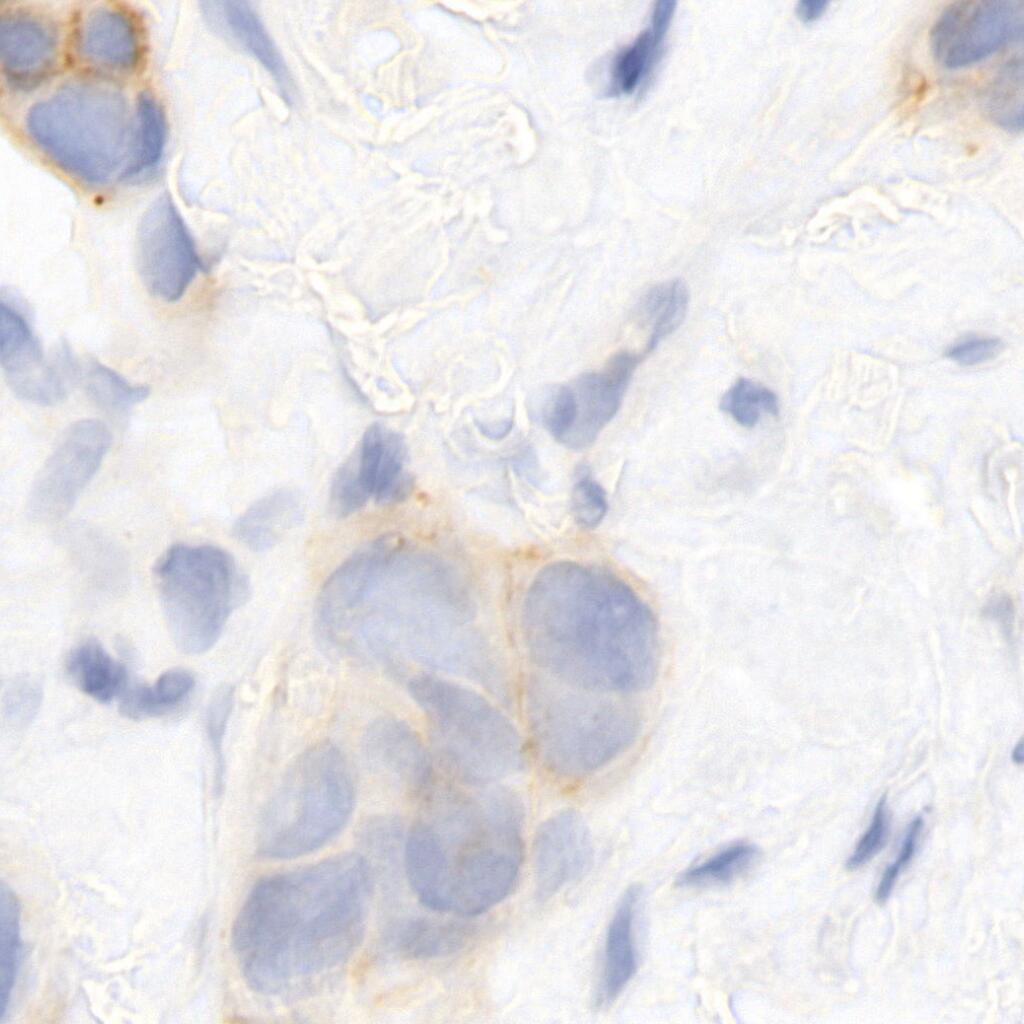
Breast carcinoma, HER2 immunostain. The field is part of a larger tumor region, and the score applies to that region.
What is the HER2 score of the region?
Region's HER2 IHC score: 1+, negative.